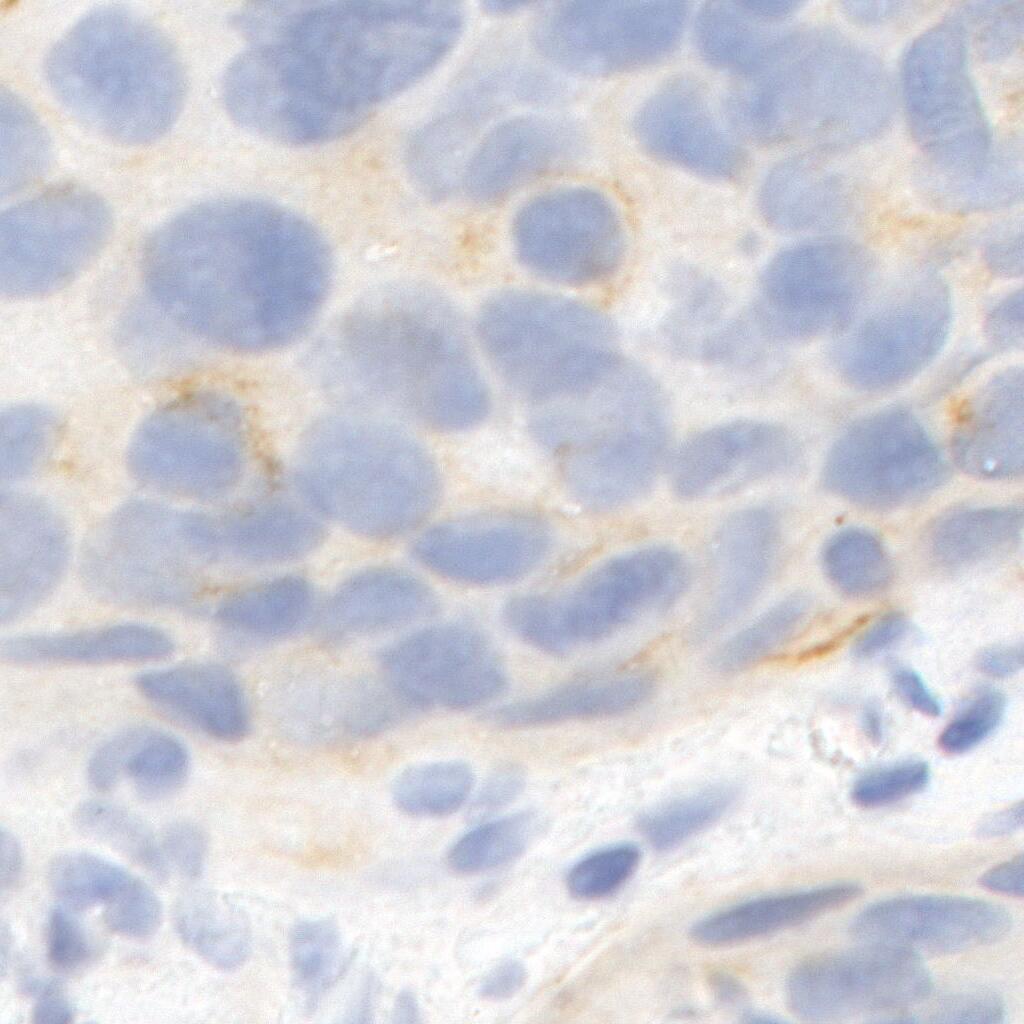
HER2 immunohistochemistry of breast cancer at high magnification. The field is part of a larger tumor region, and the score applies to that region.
IHC score of the tumor region: 0
Interpretation: negative